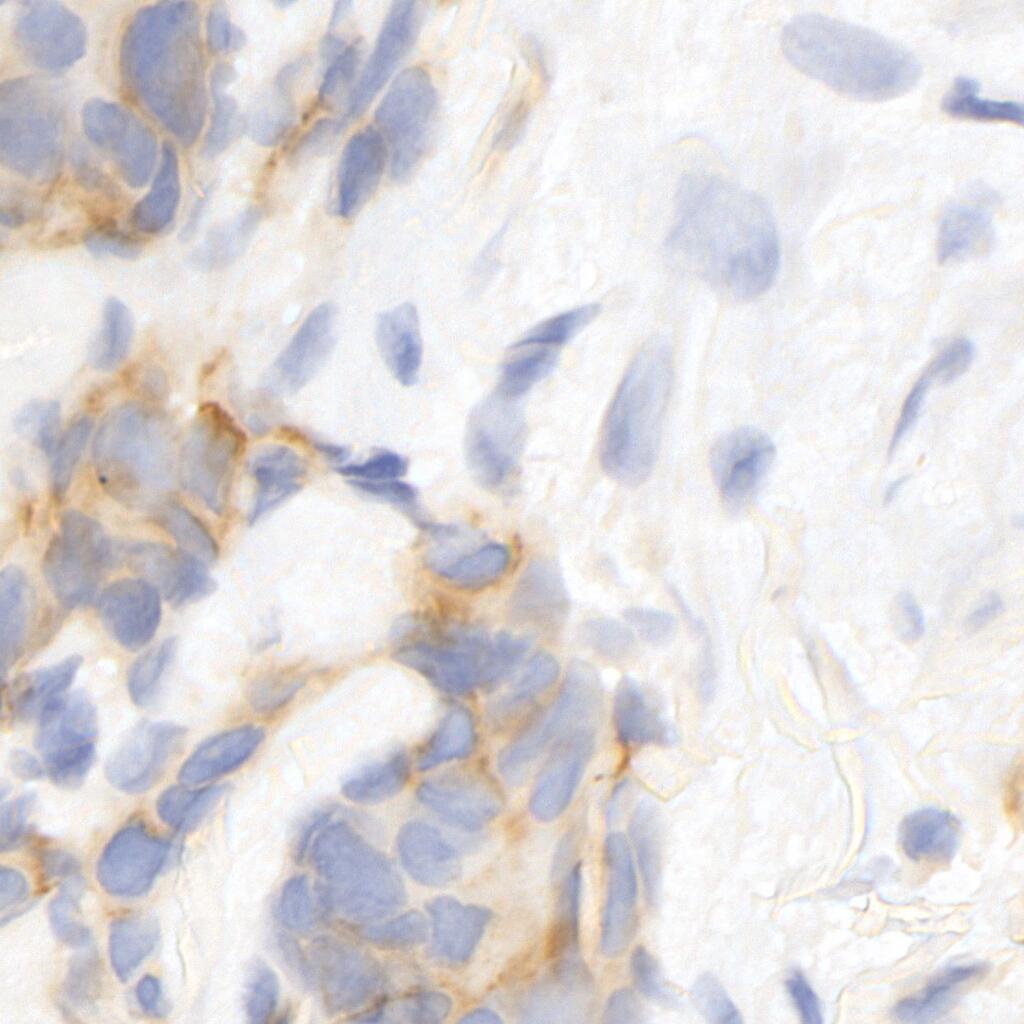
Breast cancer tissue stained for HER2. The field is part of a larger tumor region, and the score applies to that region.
The region scores 1+, which is negative.